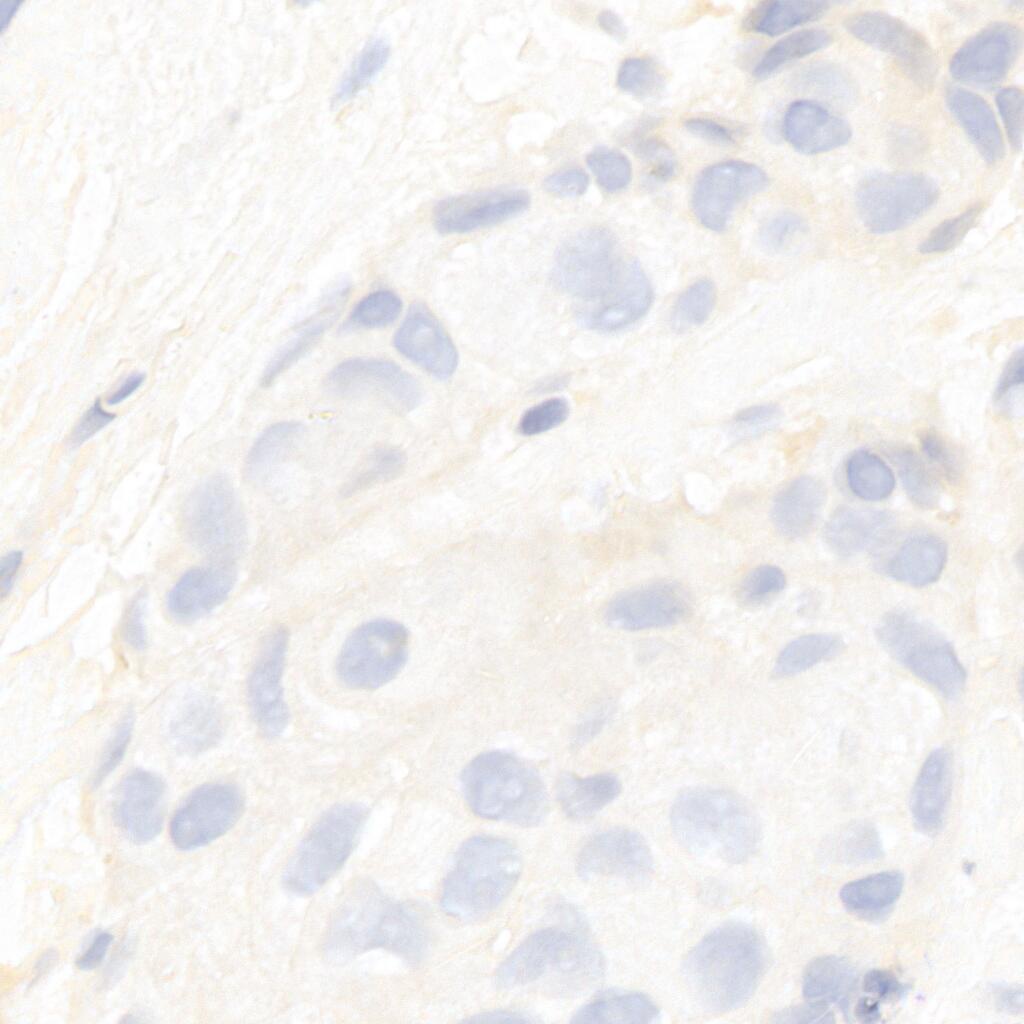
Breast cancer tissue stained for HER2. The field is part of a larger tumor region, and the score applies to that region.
The region is negative for HER2 by immunohistochemistry (score 0).